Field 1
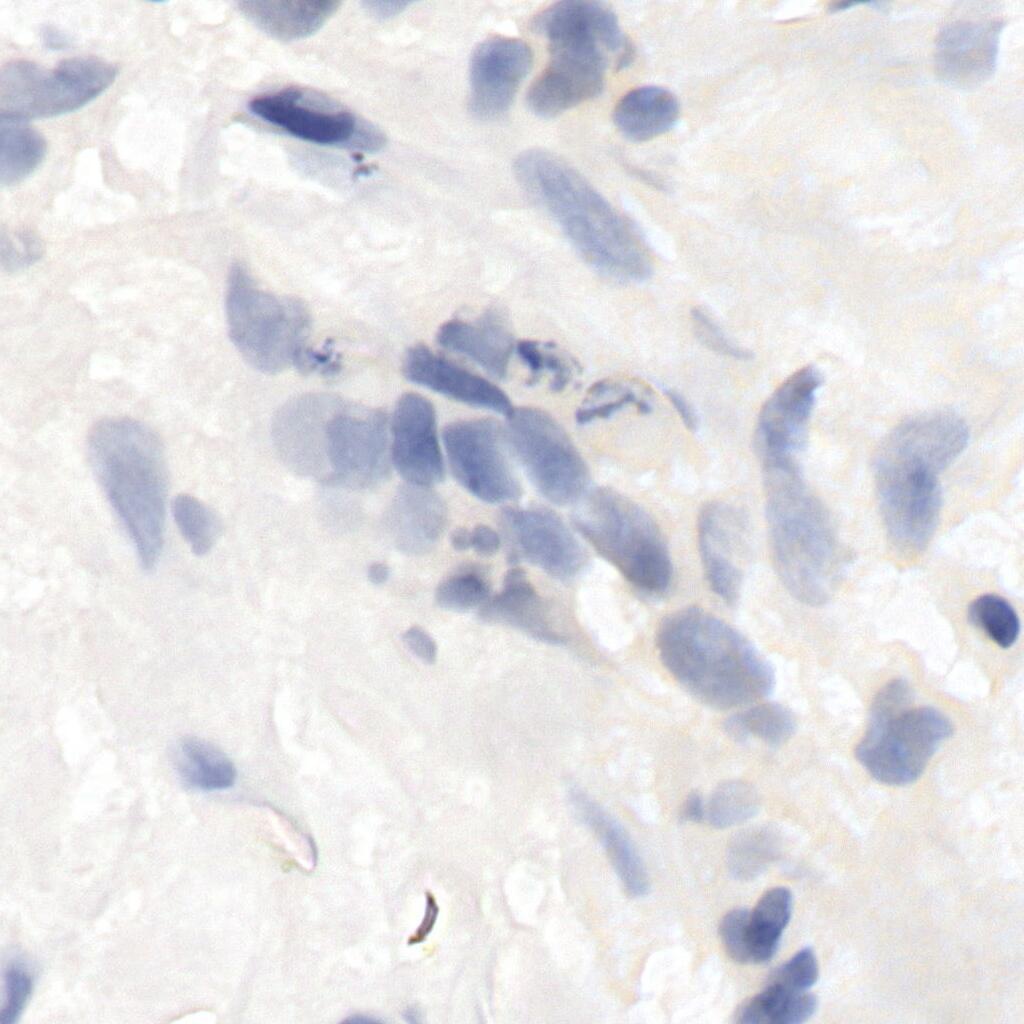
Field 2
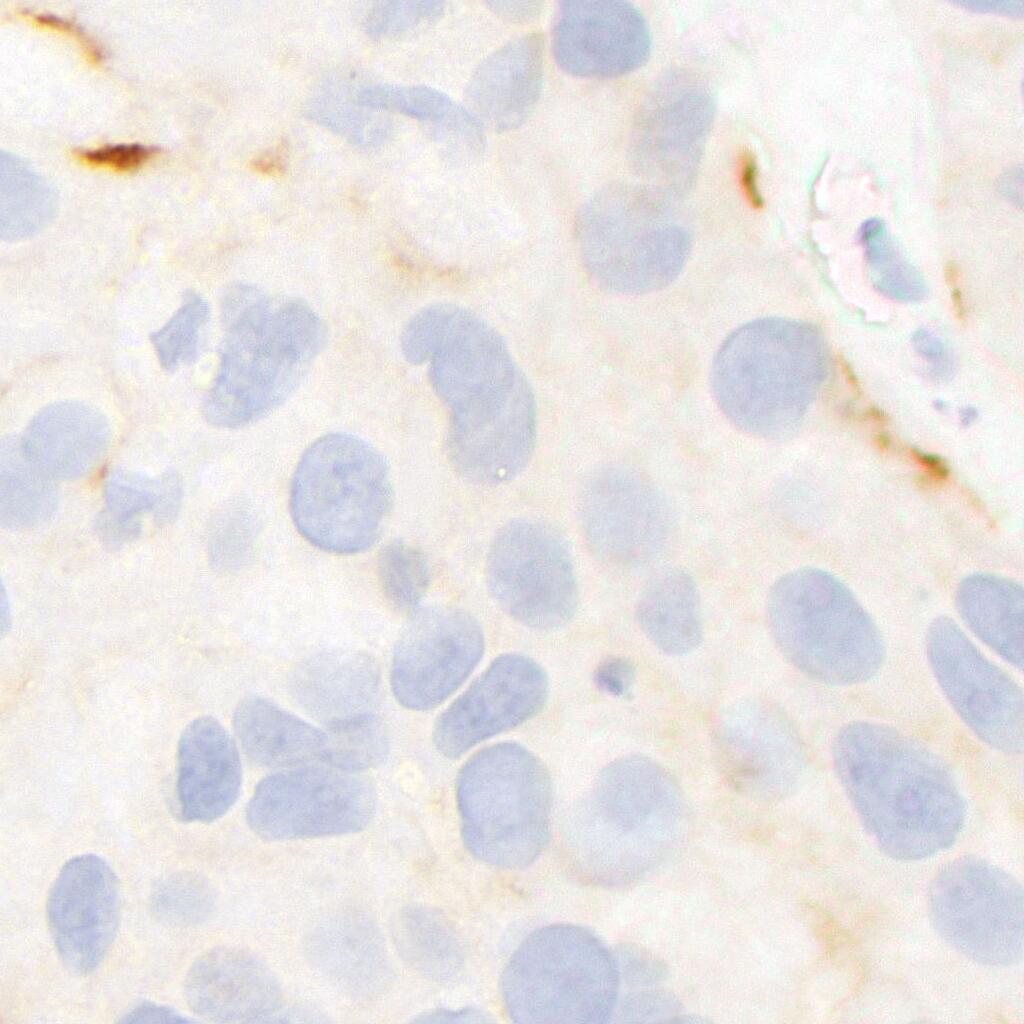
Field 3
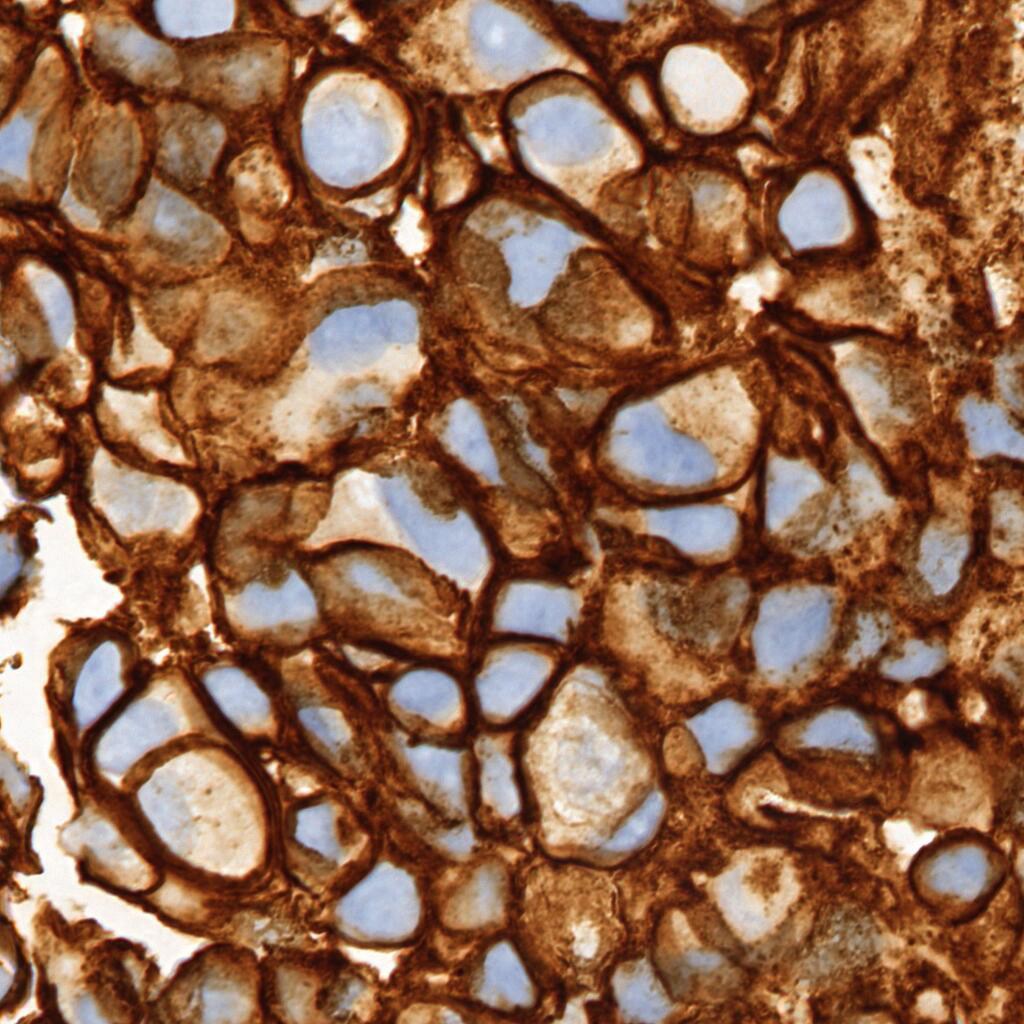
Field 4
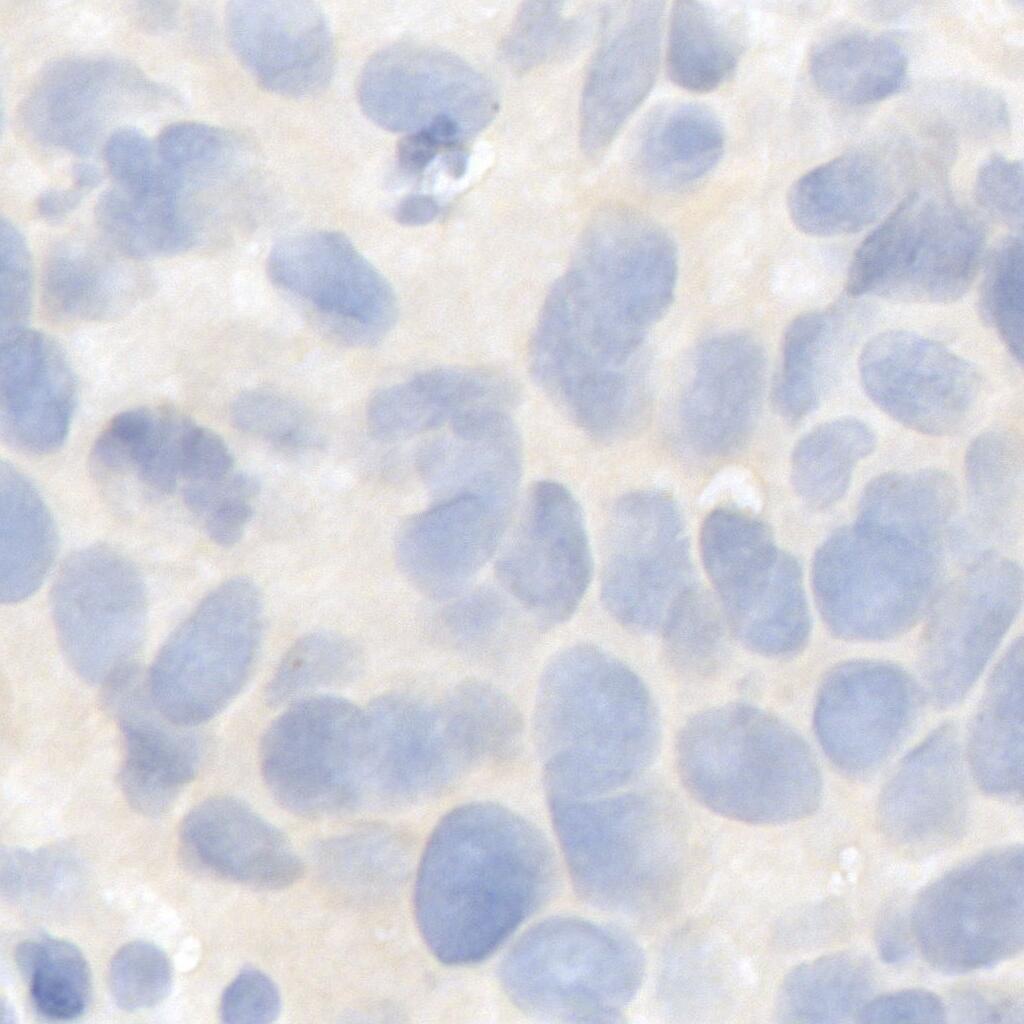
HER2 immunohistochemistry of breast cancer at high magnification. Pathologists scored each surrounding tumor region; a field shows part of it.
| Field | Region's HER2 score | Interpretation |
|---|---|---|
| 1 | 0 | negative |
| 2 | 1+ | negative |
| 3 | 3+ | positive |
| 4 | 0 | negative |